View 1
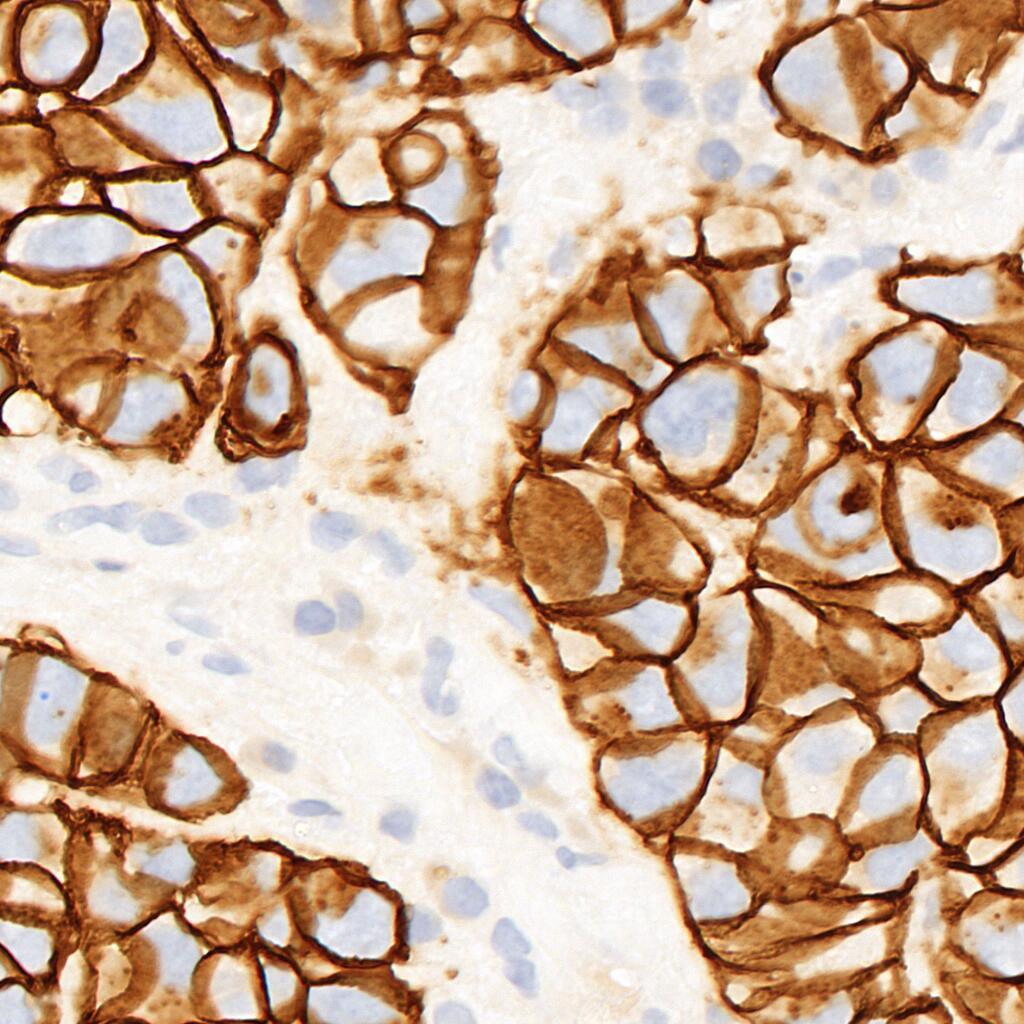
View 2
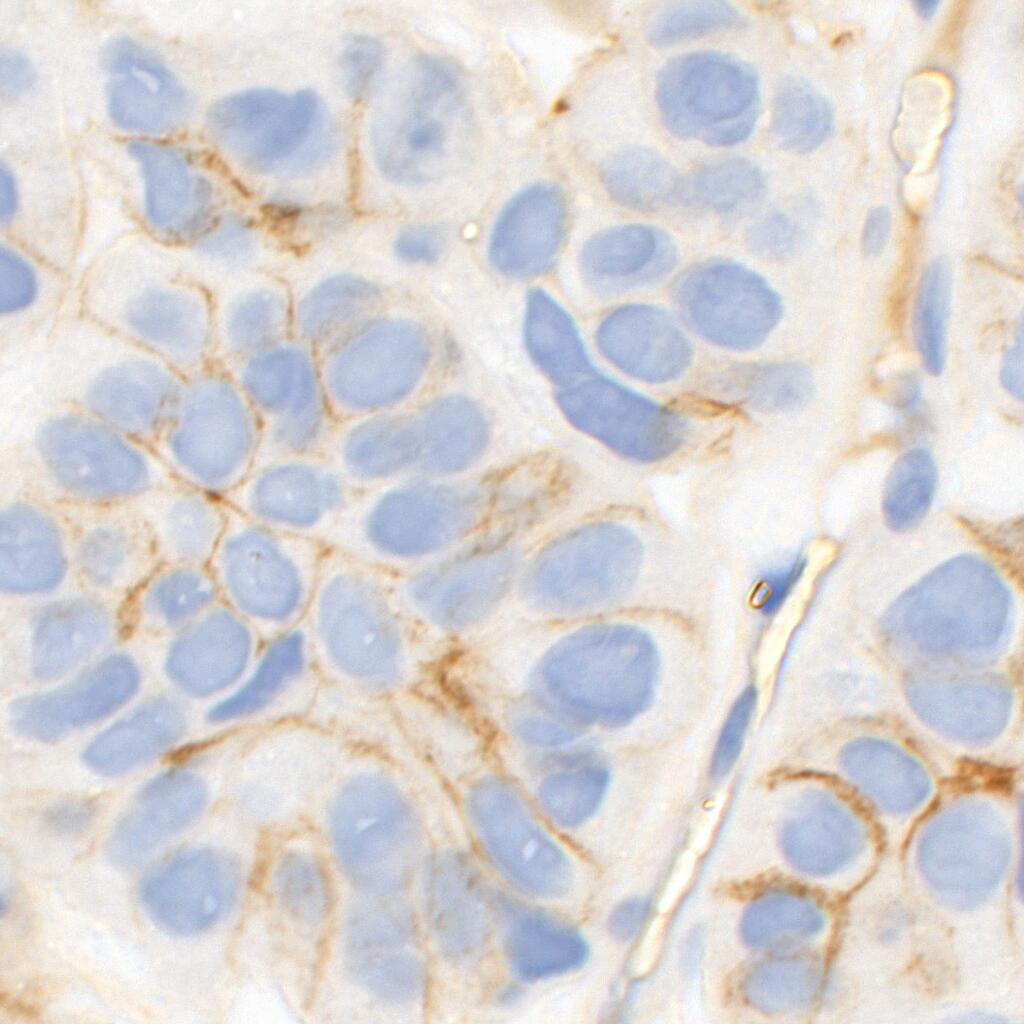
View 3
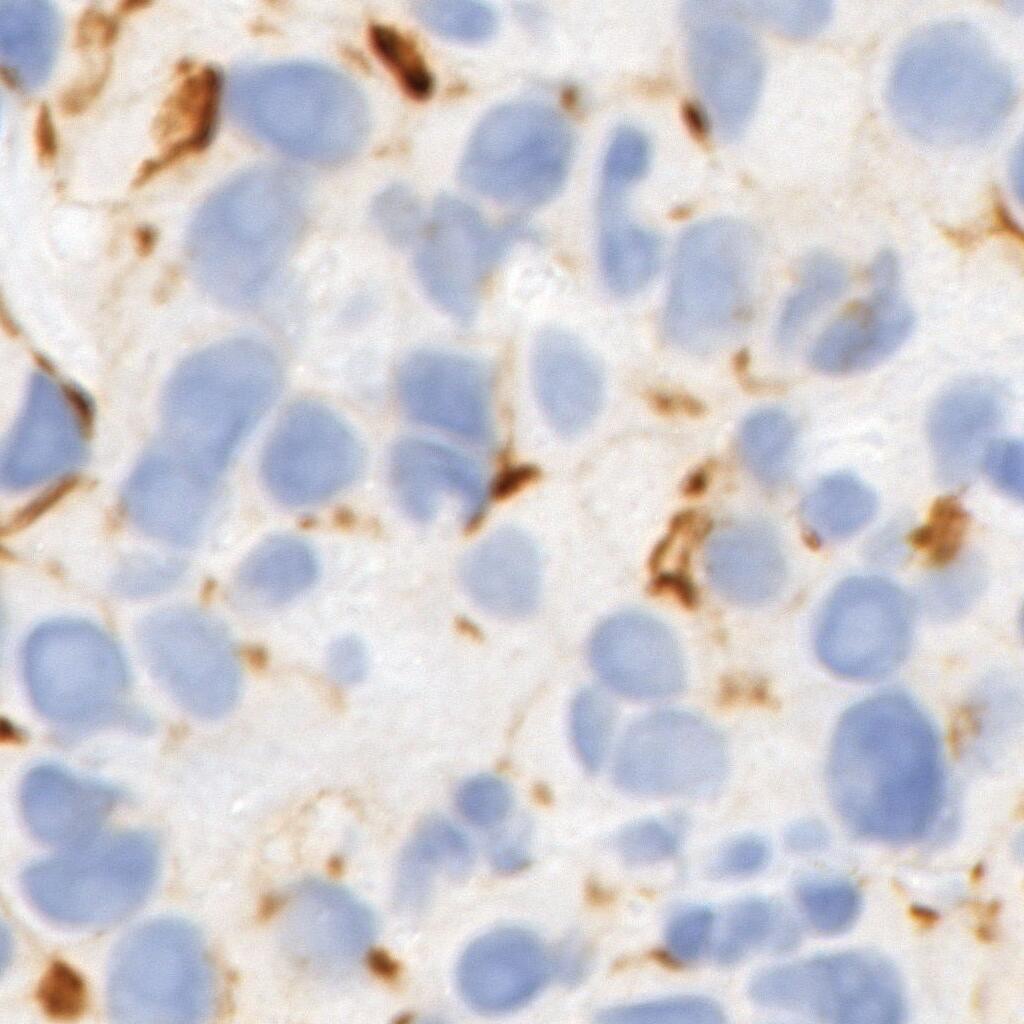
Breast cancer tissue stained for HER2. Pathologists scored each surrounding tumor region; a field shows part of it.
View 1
The region is positive for HER2 by immunohistochemistry (score 3+).
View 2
IHC score of the tumor region: 1+, negative. This score means faint or weak, incomplete membrane staining.
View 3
IHC score of the tumor region: 1+ (negative).